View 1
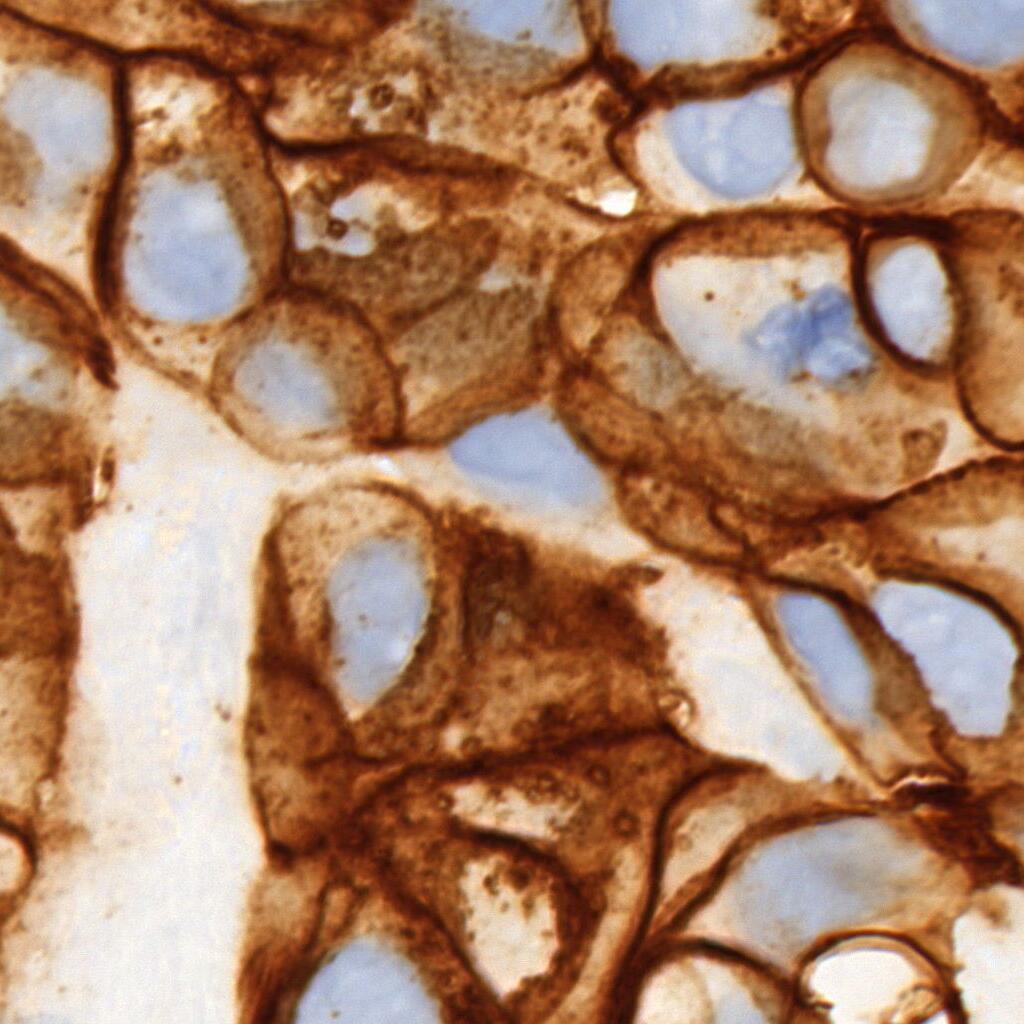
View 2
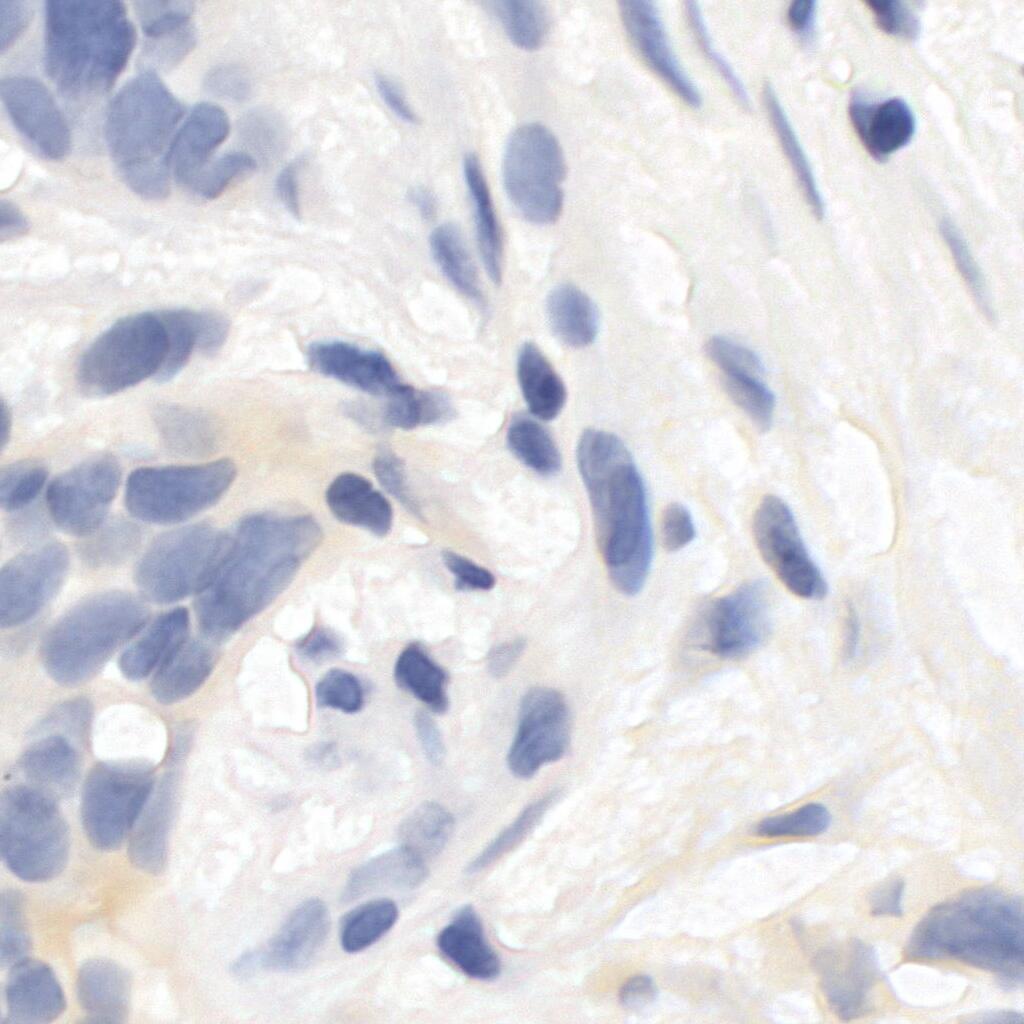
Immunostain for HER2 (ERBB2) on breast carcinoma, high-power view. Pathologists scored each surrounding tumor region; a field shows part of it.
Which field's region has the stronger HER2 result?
The region of View 1 (3+) scores higher than the region of View 2 (0).
View 1: positive.
View 2: negative.